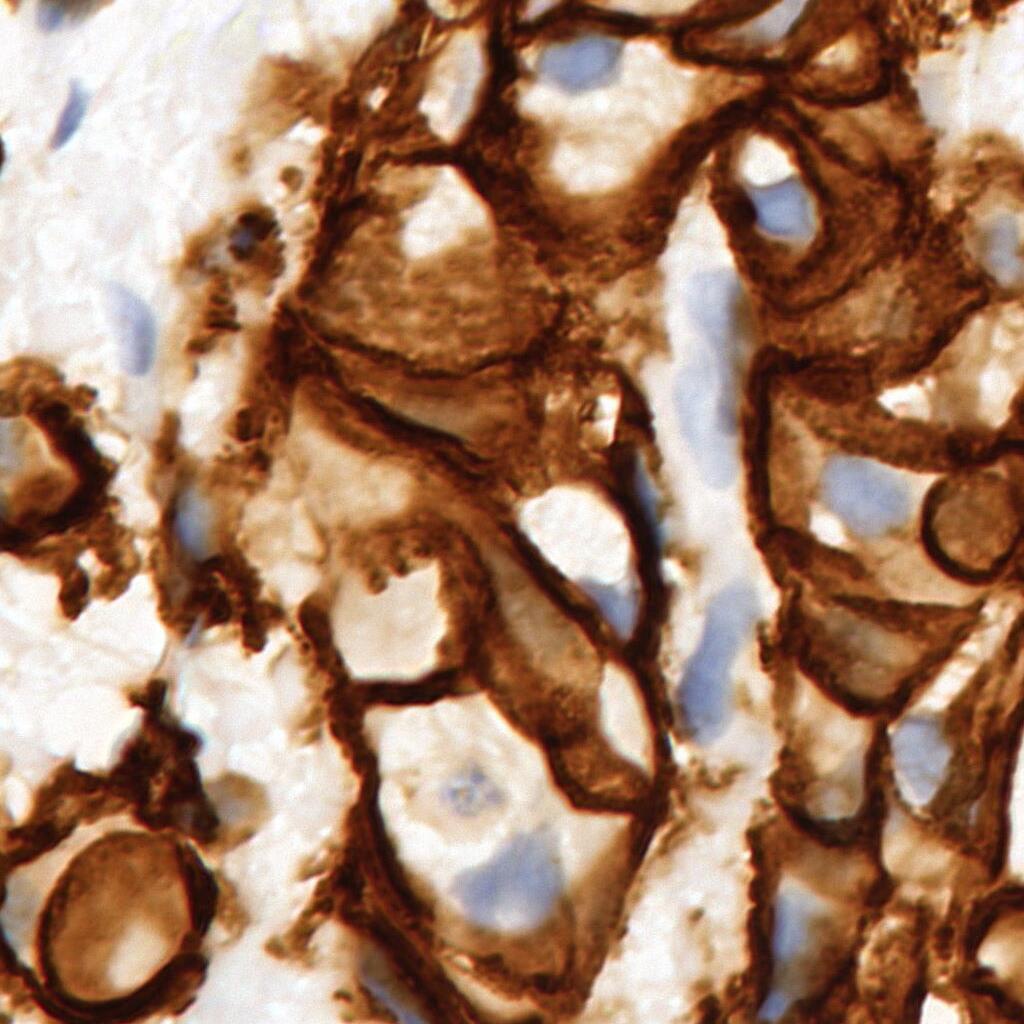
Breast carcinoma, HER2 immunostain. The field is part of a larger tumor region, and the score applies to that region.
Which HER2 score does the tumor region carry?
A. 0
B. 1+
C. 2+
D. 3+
D. 3+